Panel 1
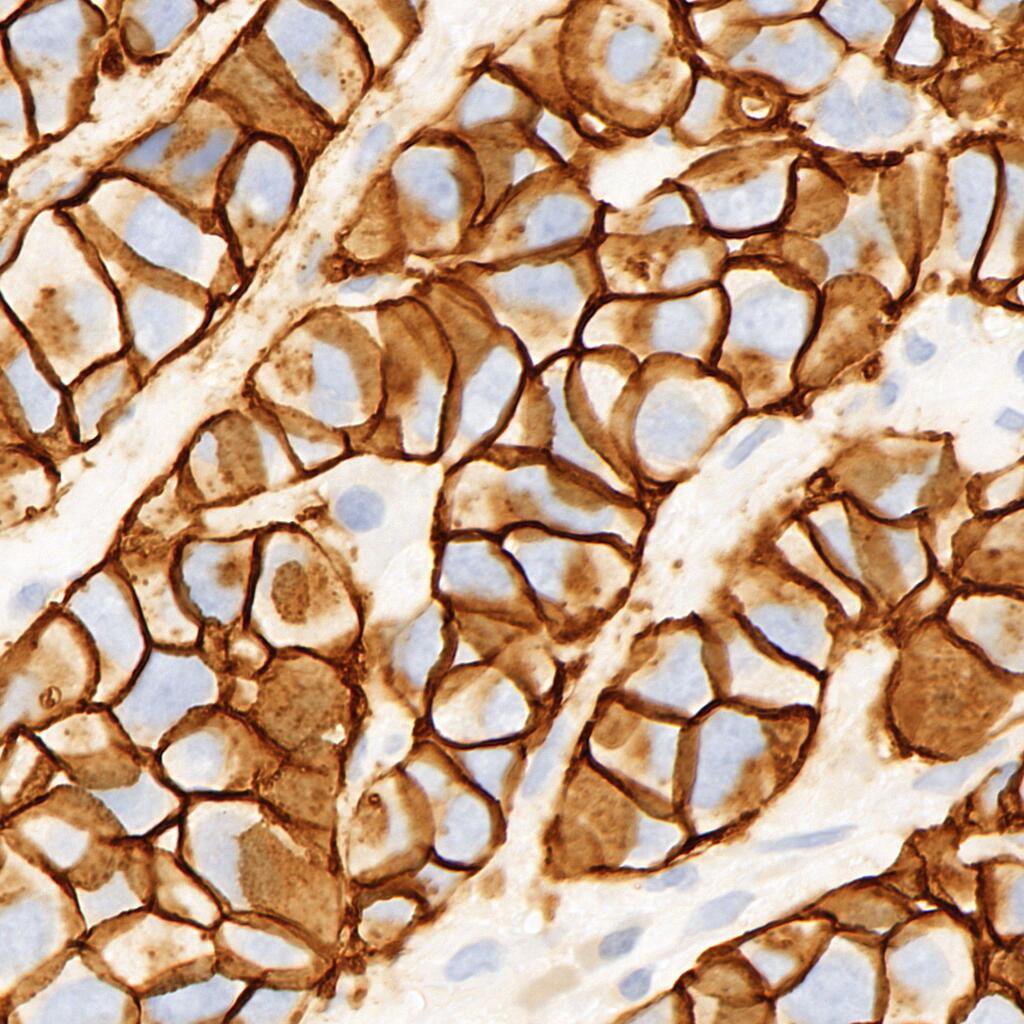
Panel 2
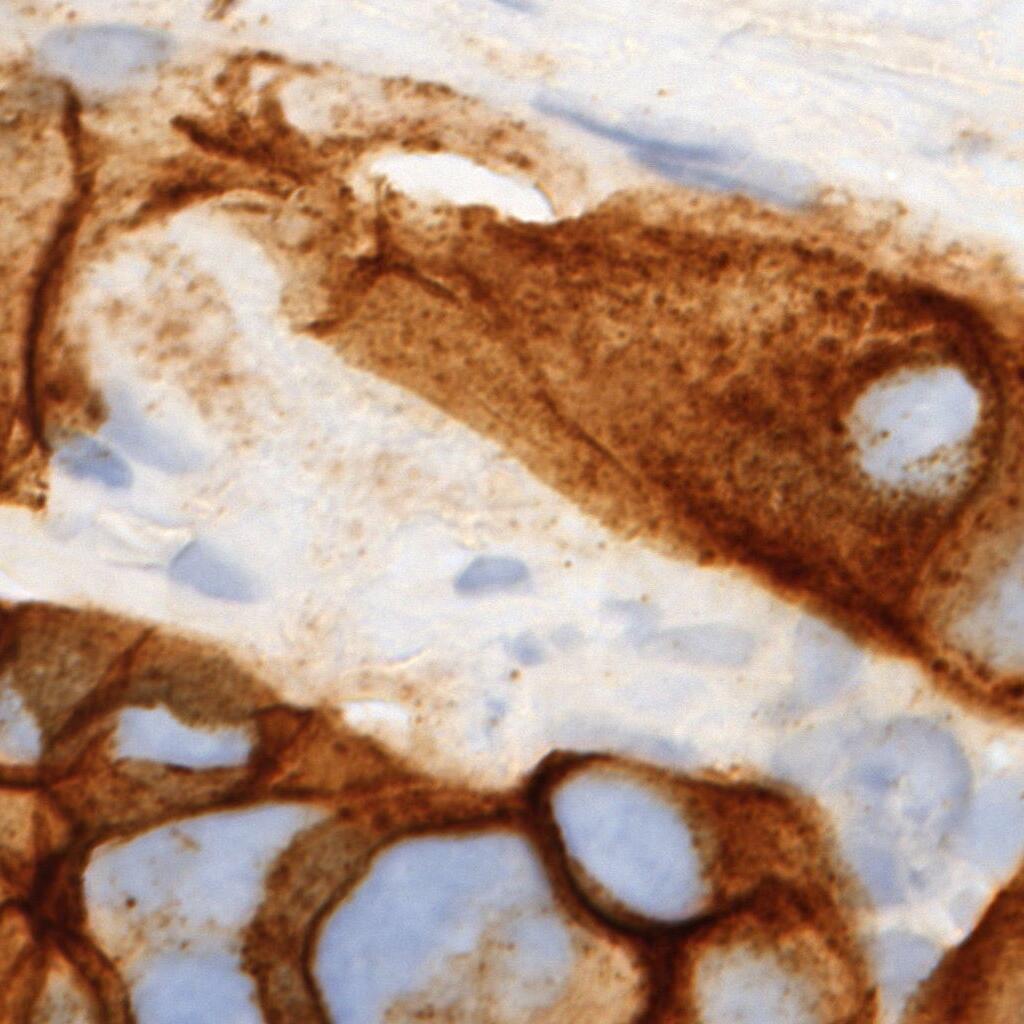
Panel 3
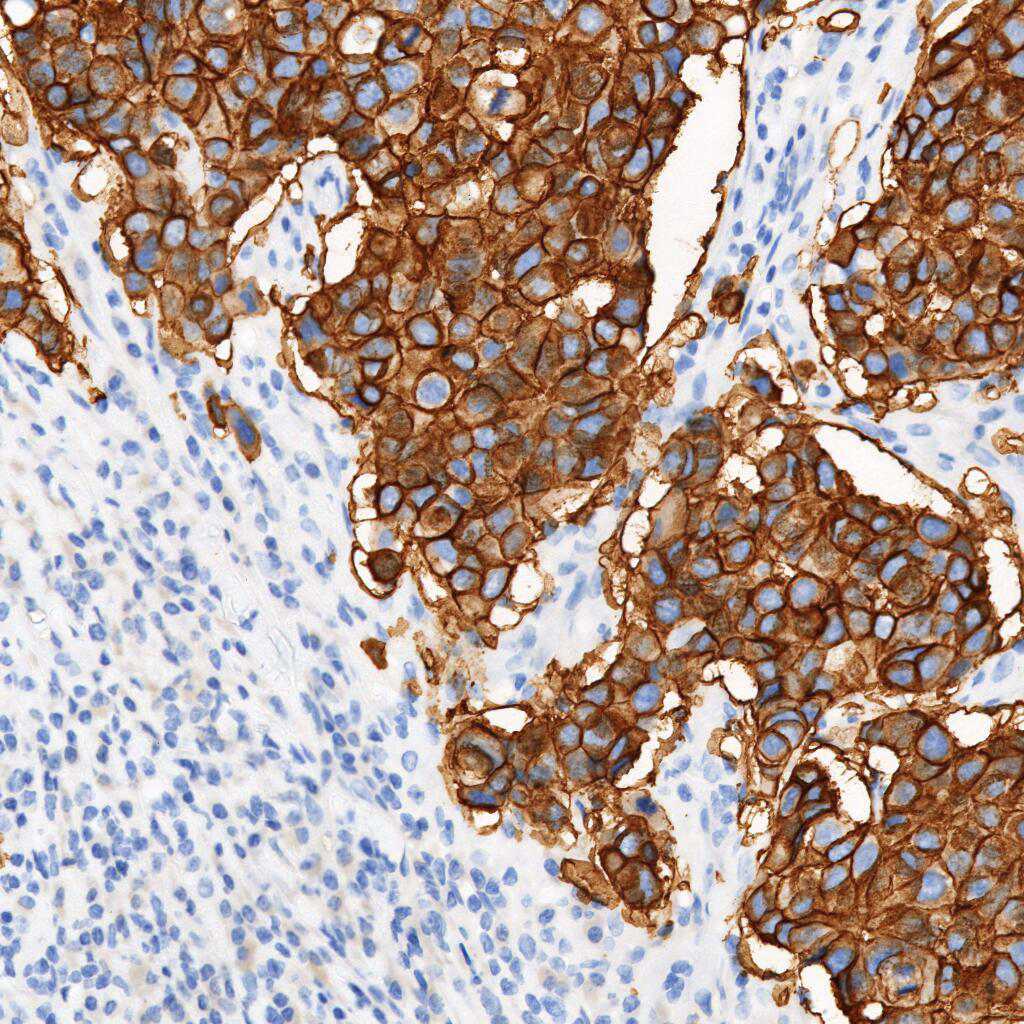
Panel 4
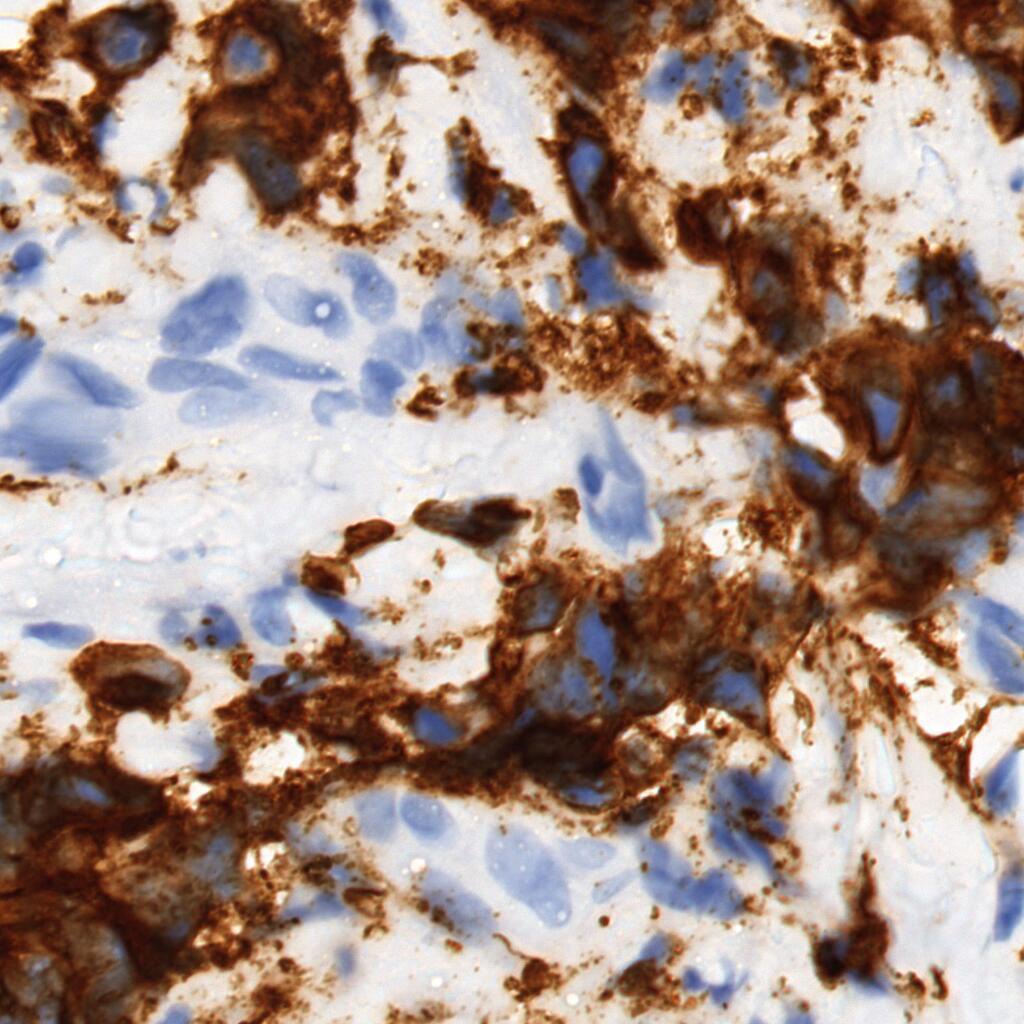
Immunostain for HER2 (ERBB2) on breast carcinoma, high-power view.
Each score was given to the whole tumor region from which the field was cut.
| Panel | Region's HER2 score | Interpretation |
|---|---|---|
| 1 | 3+ | positive |
| 2 | 3+ | positive |
| 3 | 3+ | positive |
| 4 | 3+ | positive |